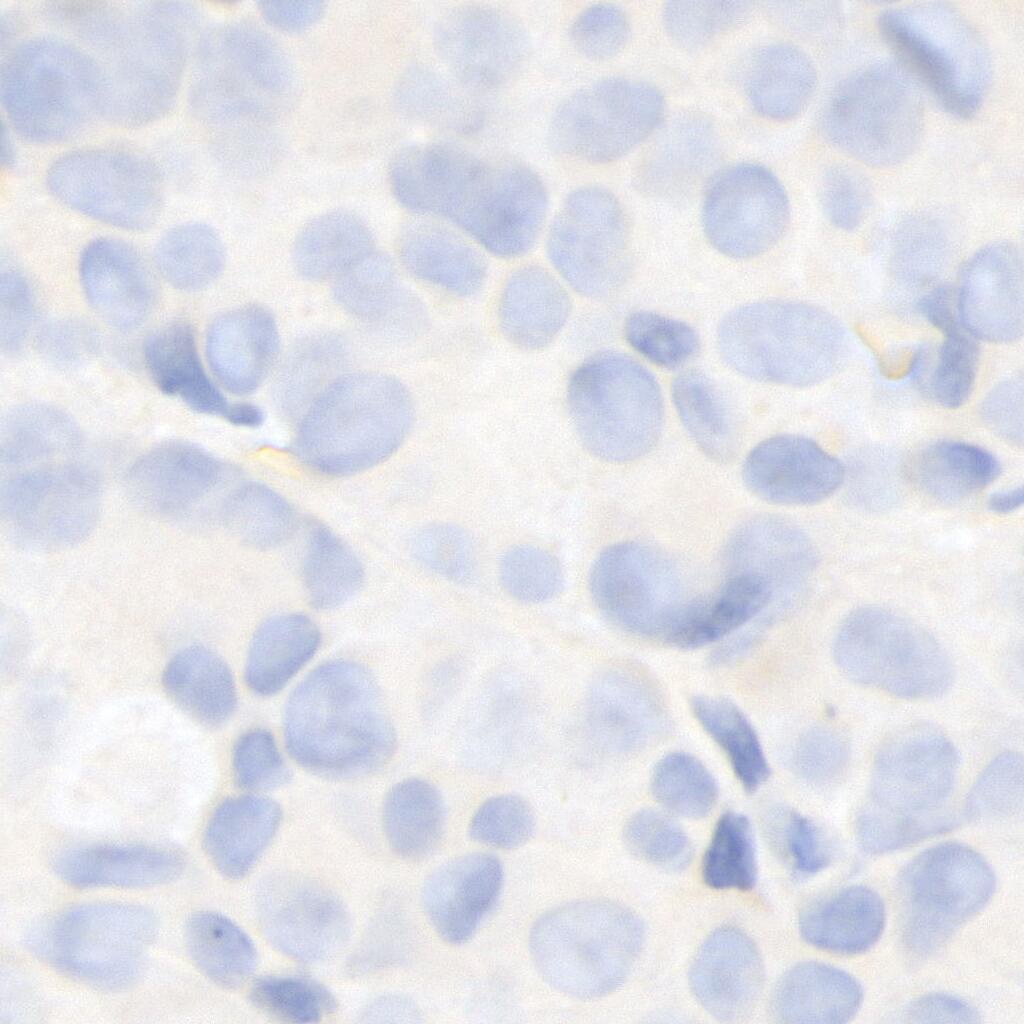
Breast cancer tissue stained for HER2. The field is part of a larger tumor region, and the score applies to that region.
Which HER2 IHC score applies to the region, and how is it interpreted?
HER2 score of the region: 0, negative.